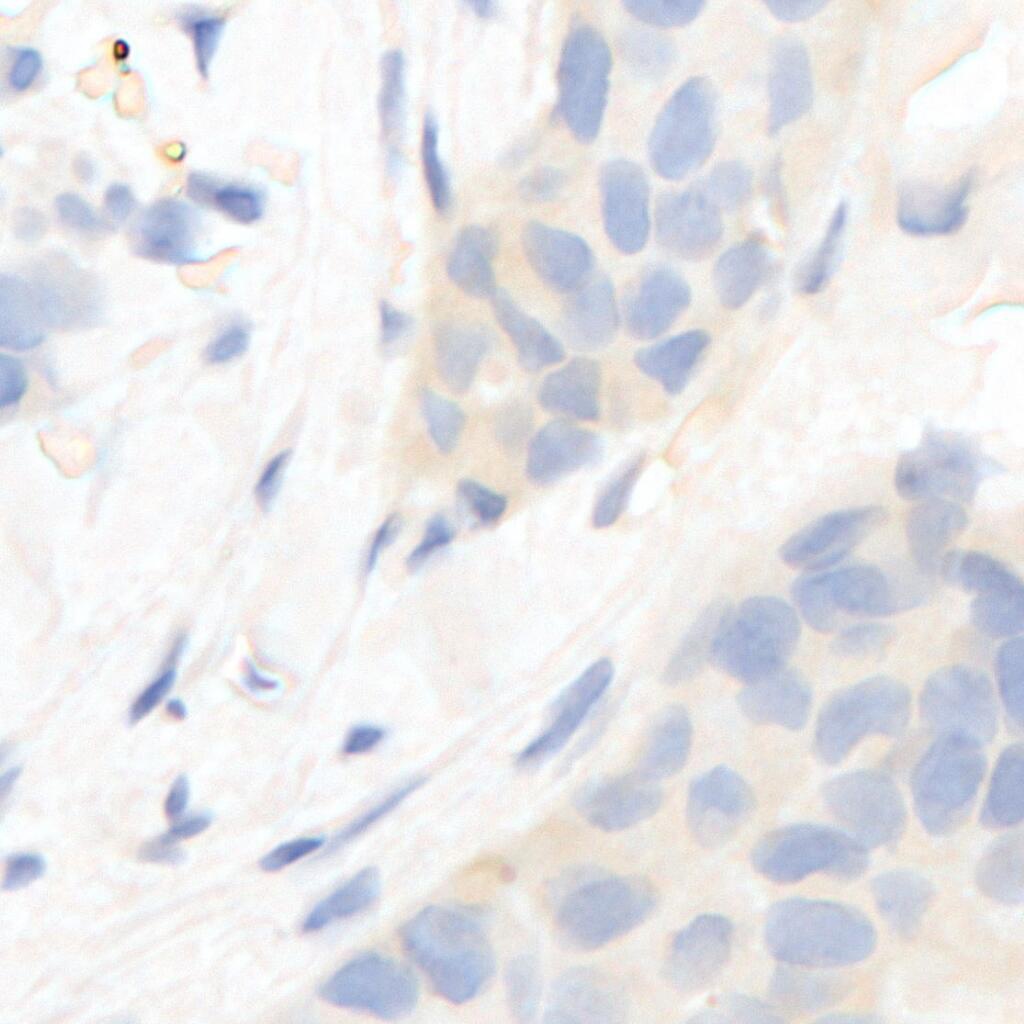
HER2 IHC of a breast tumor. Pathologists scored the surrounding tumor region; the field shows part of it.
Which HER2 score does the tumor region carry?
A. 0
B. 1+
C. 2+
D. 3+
A. 0